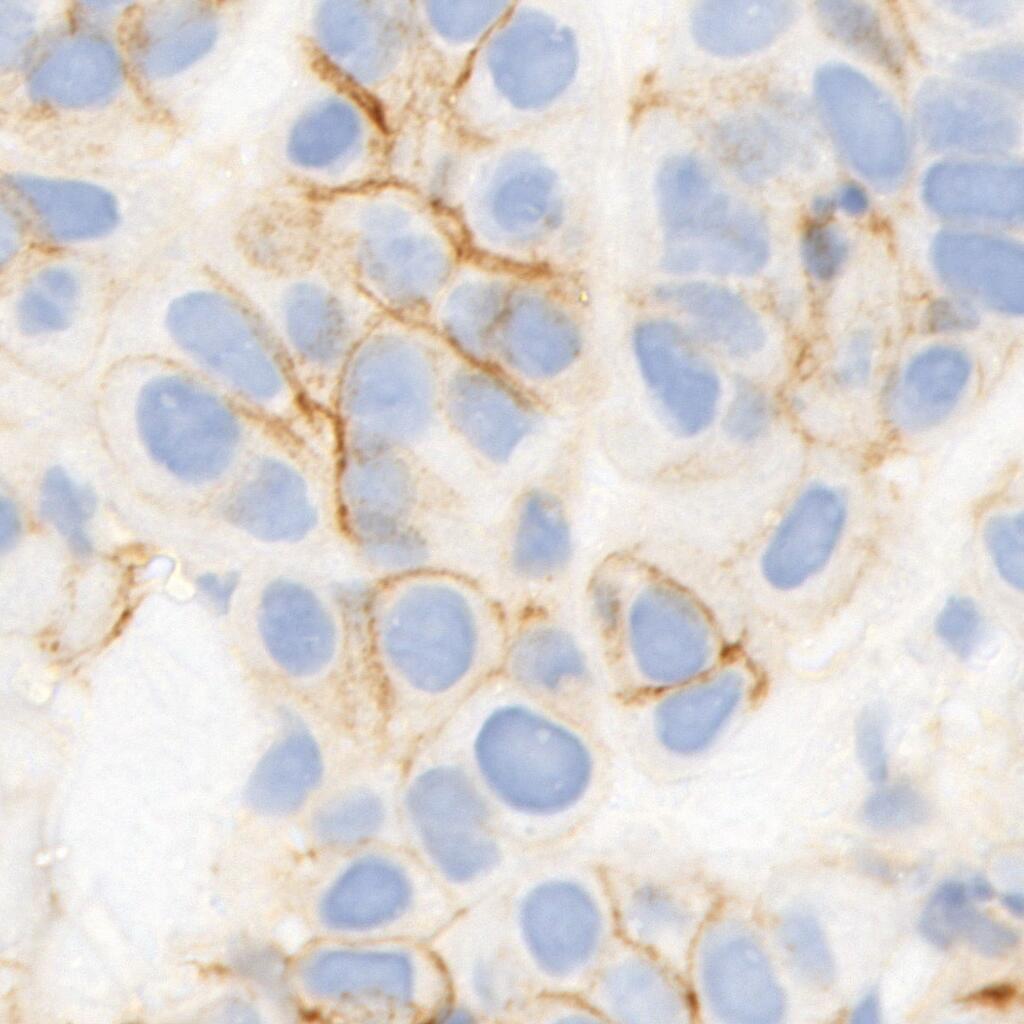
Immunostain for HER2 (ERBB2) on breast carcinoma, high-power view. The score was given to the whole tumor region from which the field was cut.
The region is negative for HER2 by immunohistochemistry (score 1+).